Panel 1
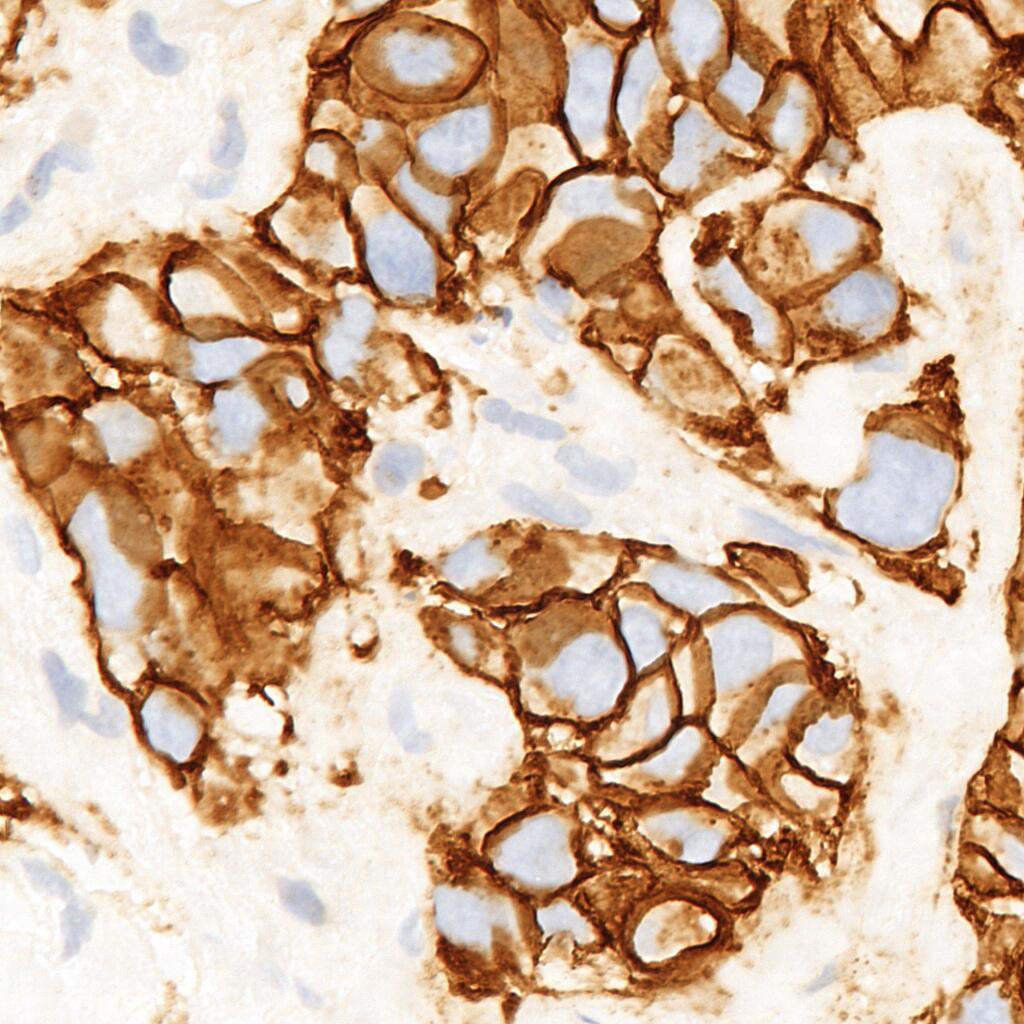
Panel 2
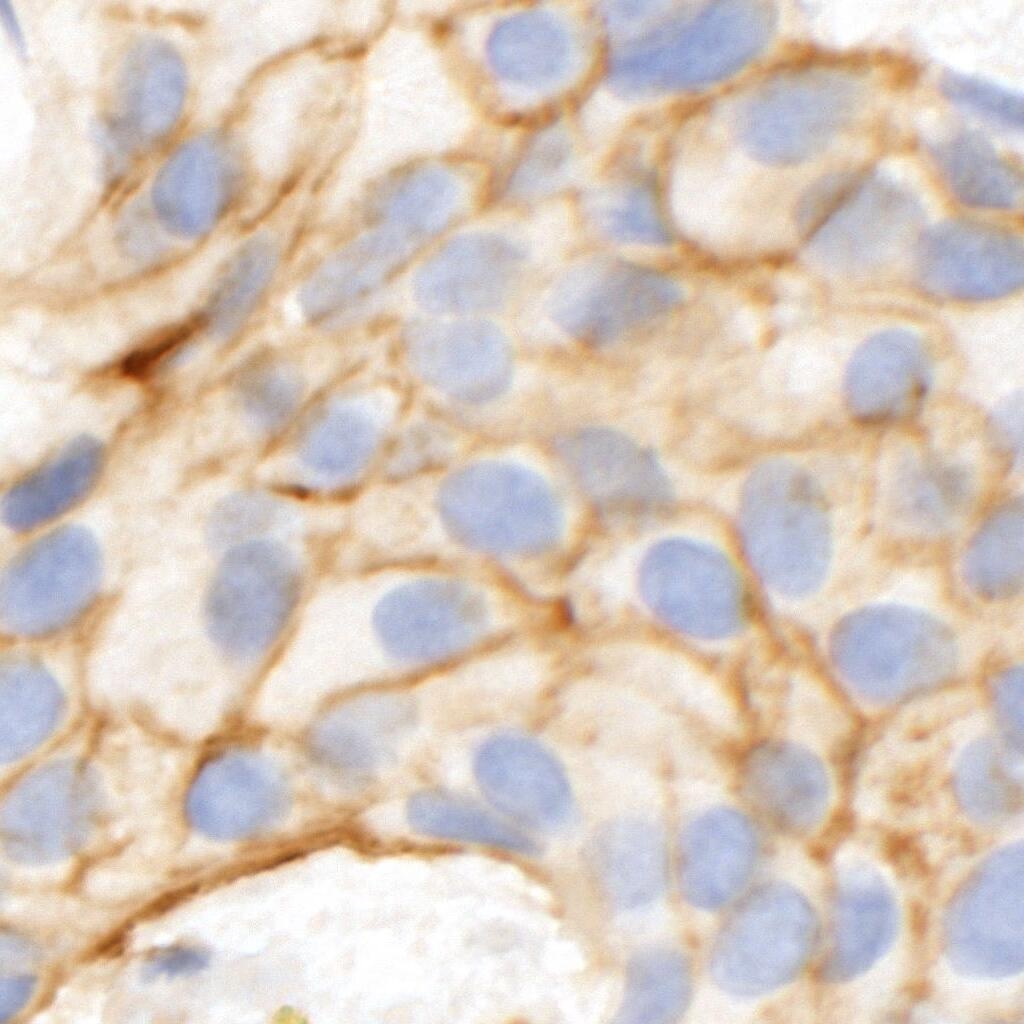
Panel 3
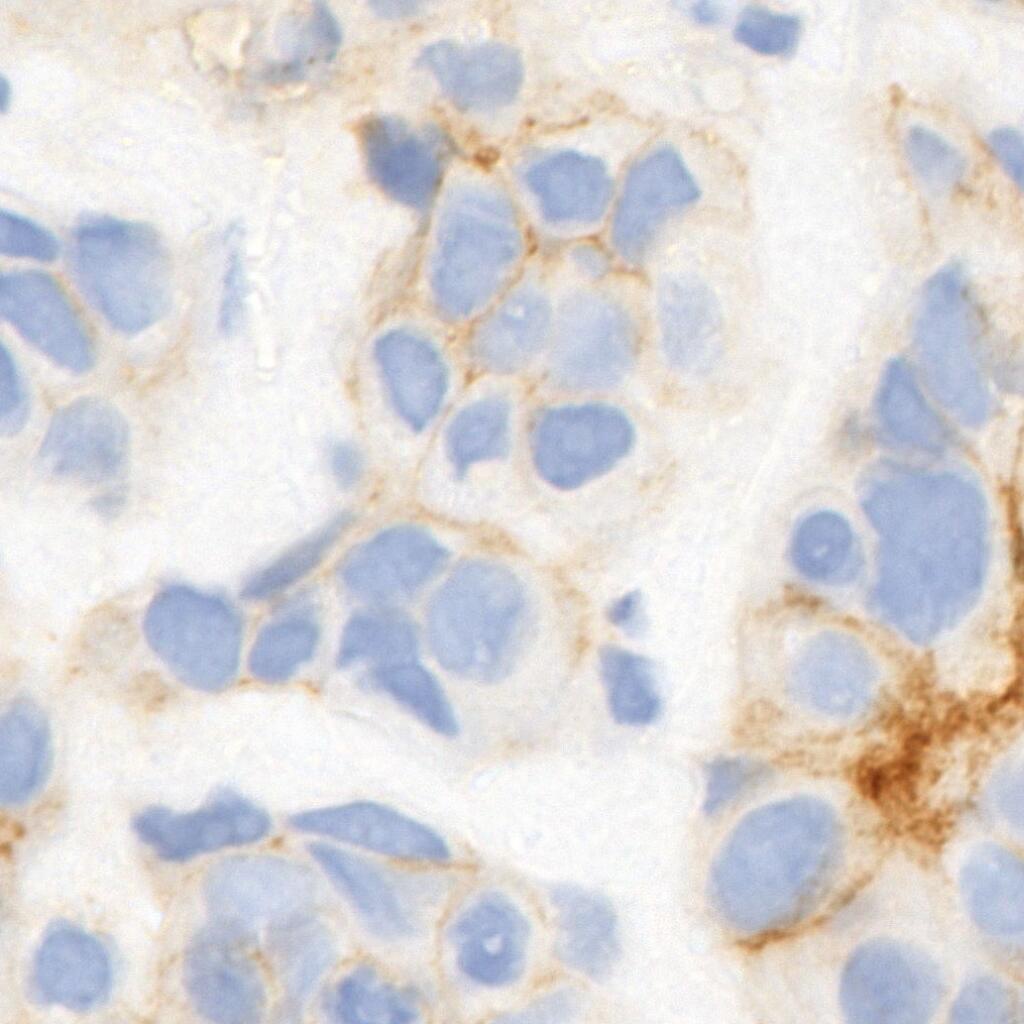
Breast cancer tissue stained for HER2.
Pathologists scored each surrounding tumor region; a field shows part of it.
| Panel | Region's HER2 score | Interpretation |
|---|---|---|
| 1 | 3+ | positive |
| 2 | 2+ | equivocal |
| 3 | 1+ | negative |